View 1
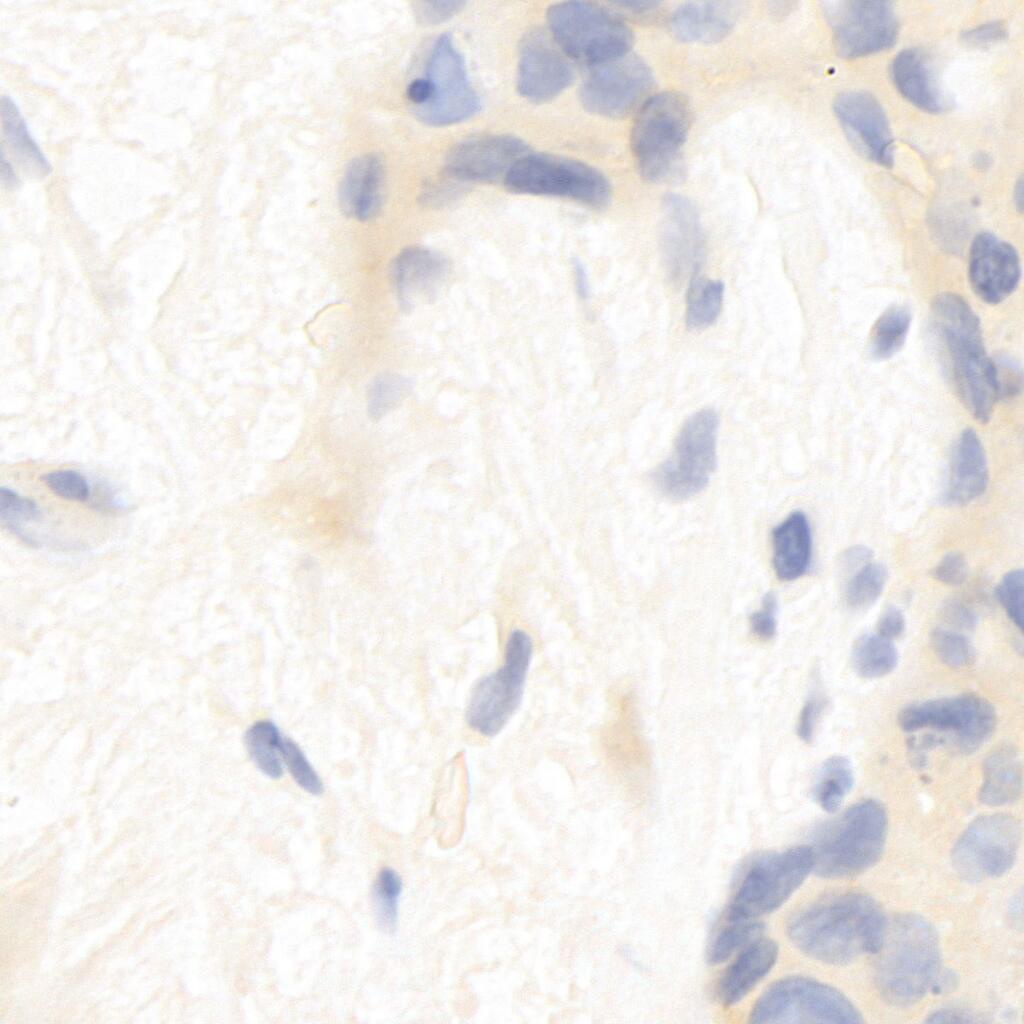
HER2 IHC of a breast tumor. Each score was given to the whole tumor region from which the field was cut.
The region scores 0, which is negative.
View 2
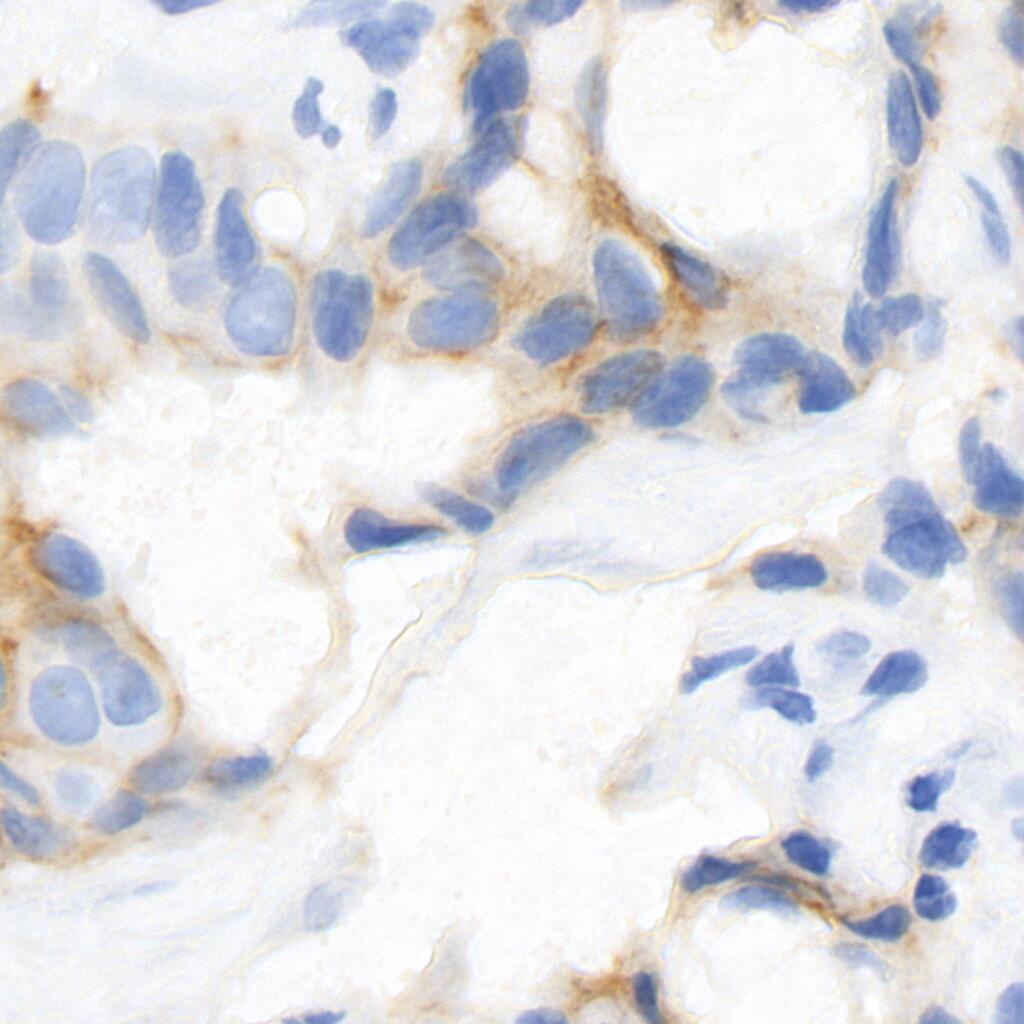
IHC score of the tumor region: 1+ (negative).
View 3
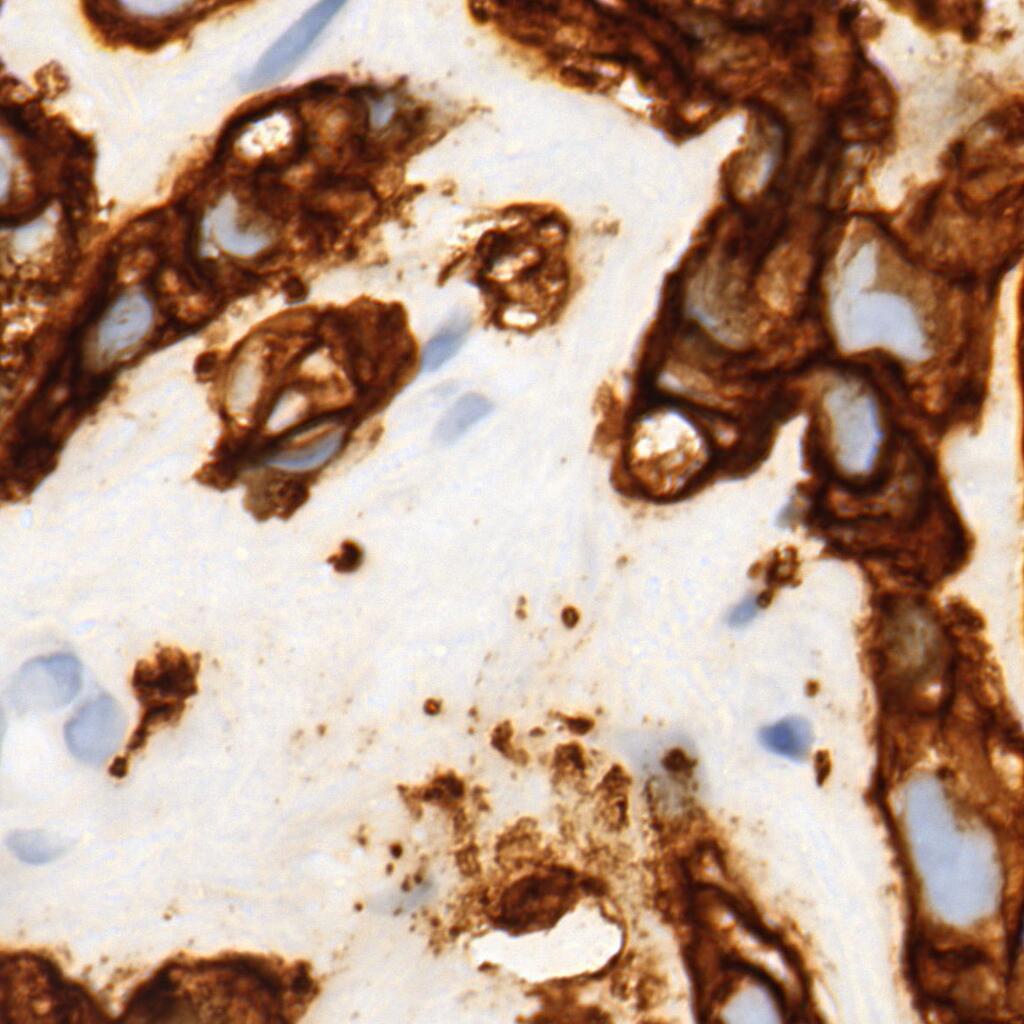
HER2 score of the region: 3+ (positive).